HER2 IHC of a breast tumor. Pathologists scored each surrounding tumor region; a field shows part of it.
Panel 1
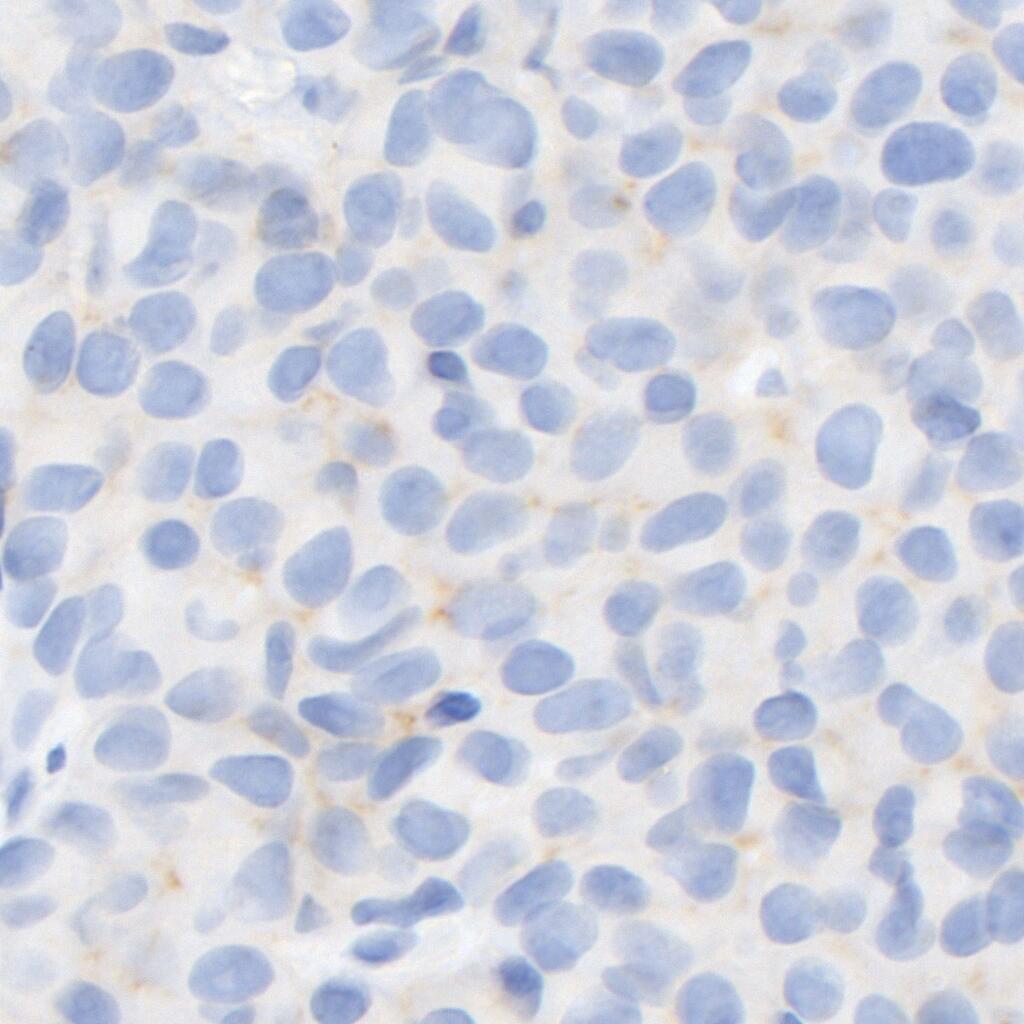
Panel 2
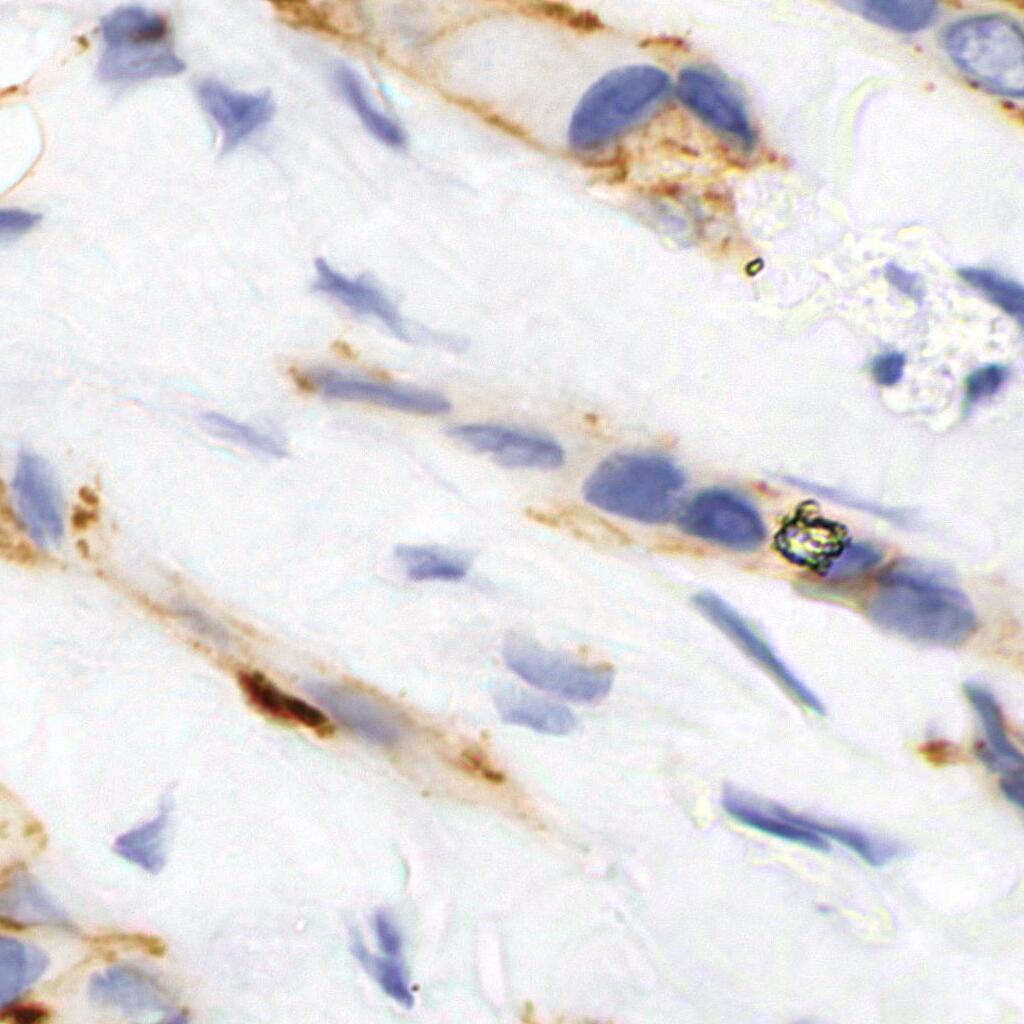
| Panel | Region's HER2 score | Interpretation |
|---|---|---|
| 1 | 0 | negative |
| 2 | 1+ | negative |